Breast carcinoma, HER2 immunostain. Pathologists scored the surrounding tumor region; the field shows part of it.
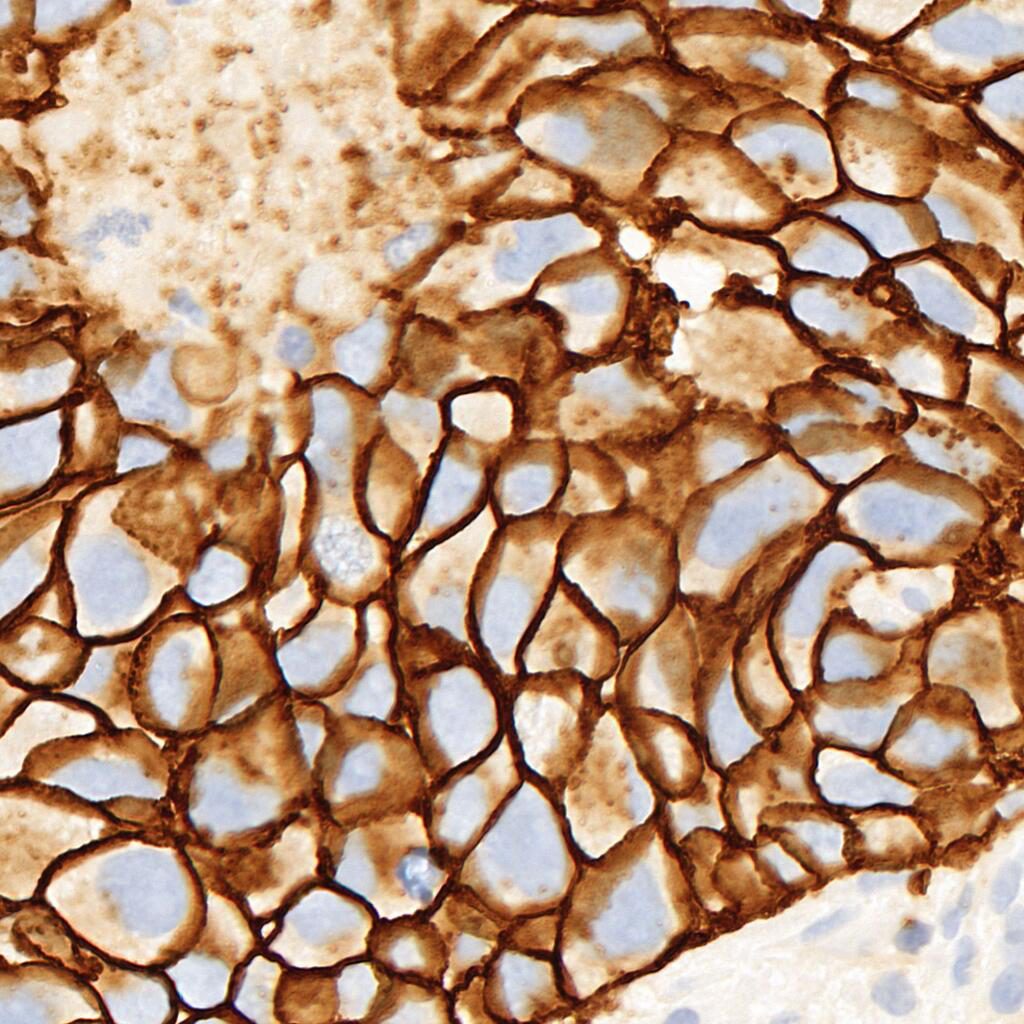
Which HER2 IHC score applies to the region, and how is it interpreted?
The region scores 3+, which is positive.